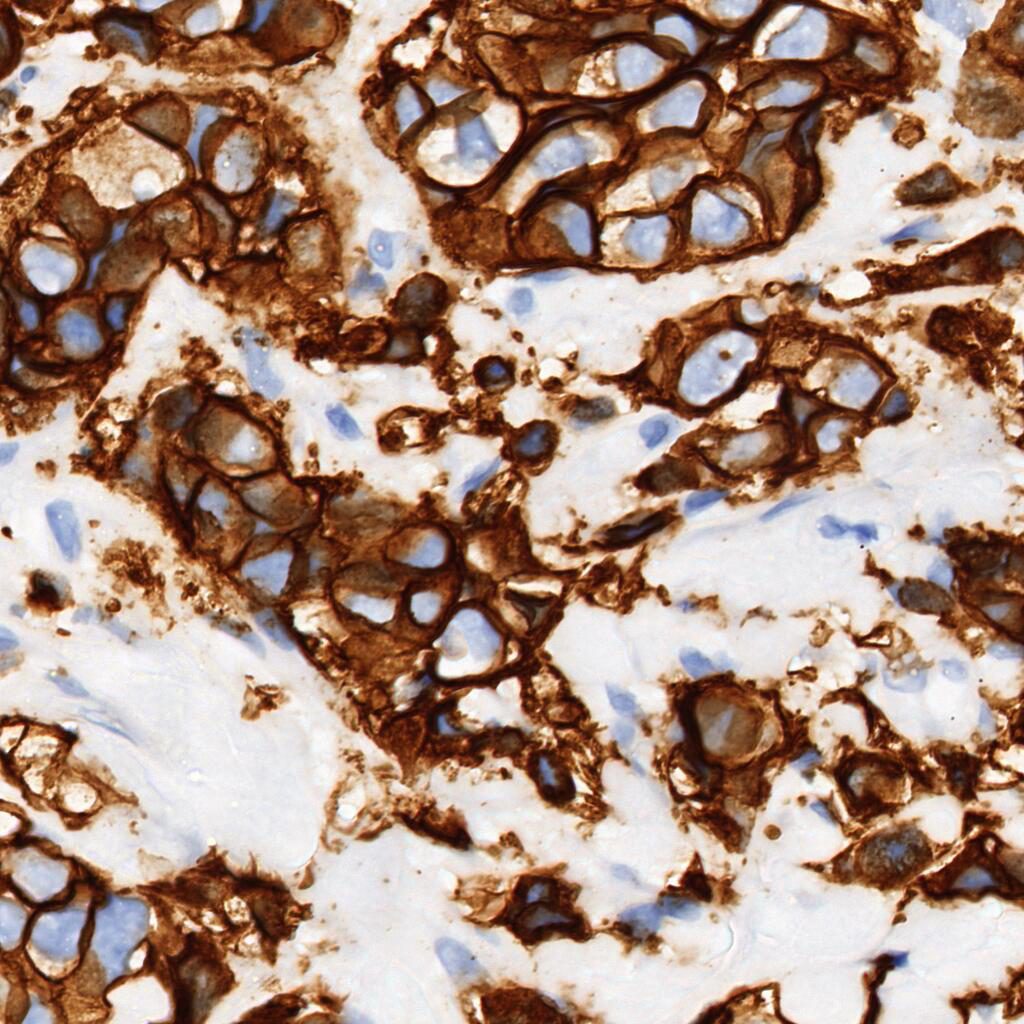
HER2 IHC of a breast tumor.
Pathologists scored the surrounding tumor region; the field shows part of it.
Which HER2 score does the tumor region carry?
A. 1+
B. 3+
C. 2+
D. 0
B. 3+